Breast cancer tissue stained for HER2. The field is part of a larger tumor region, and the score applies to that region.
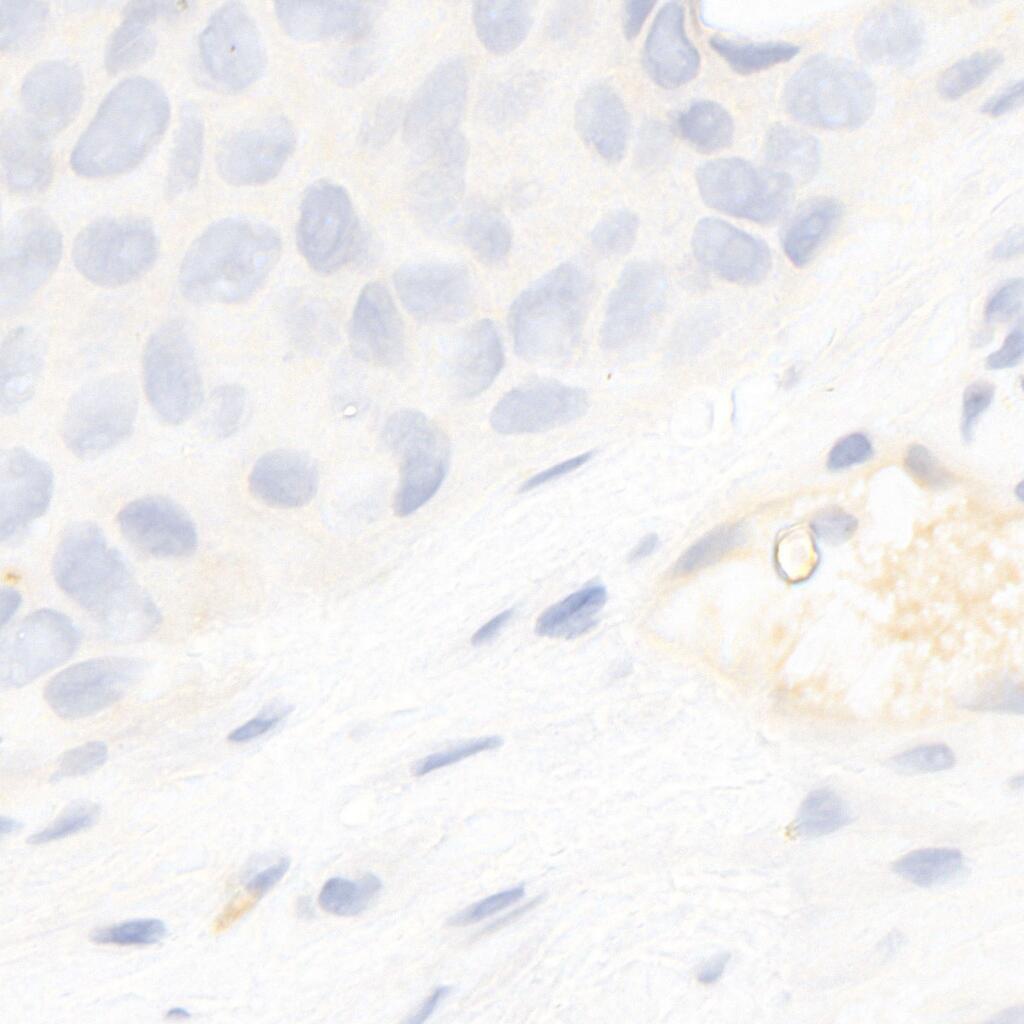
{"region_her2_ihc_score": "0", "interpretation": "negative"}